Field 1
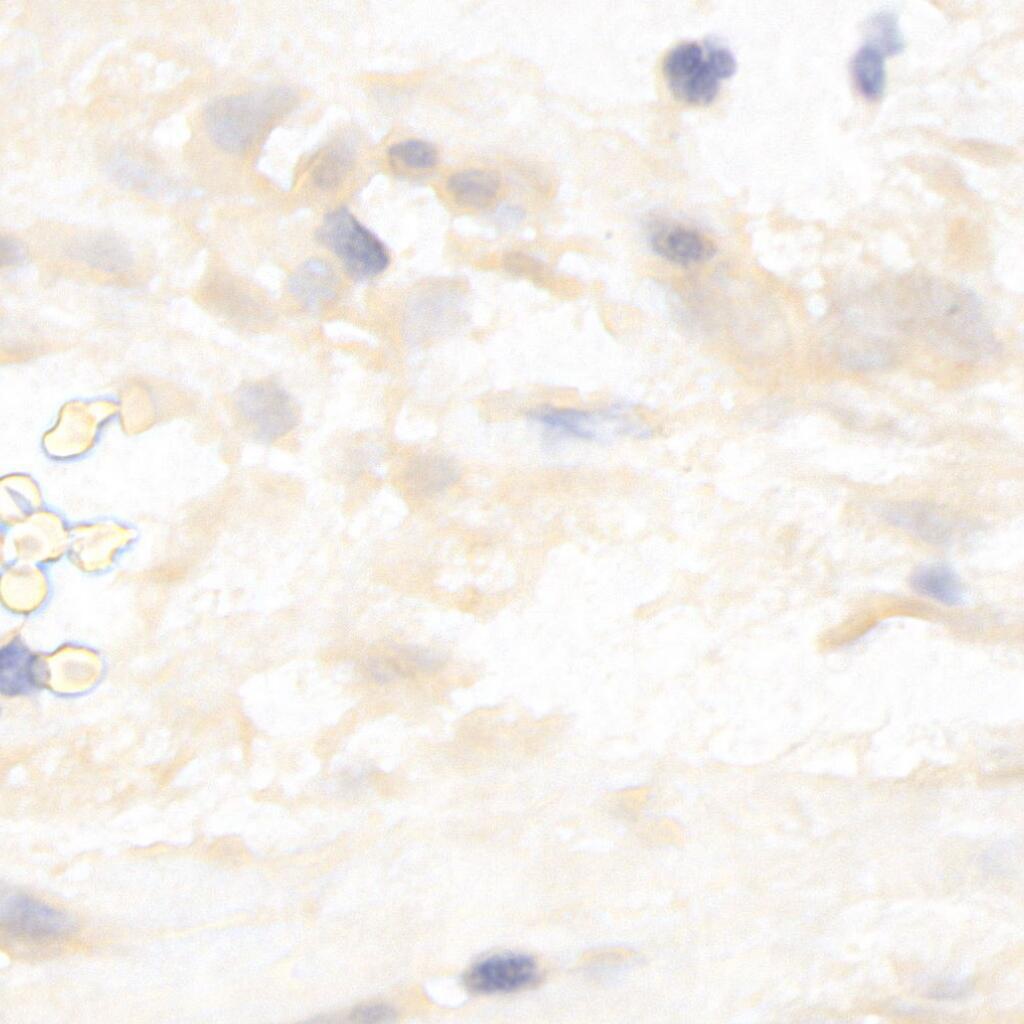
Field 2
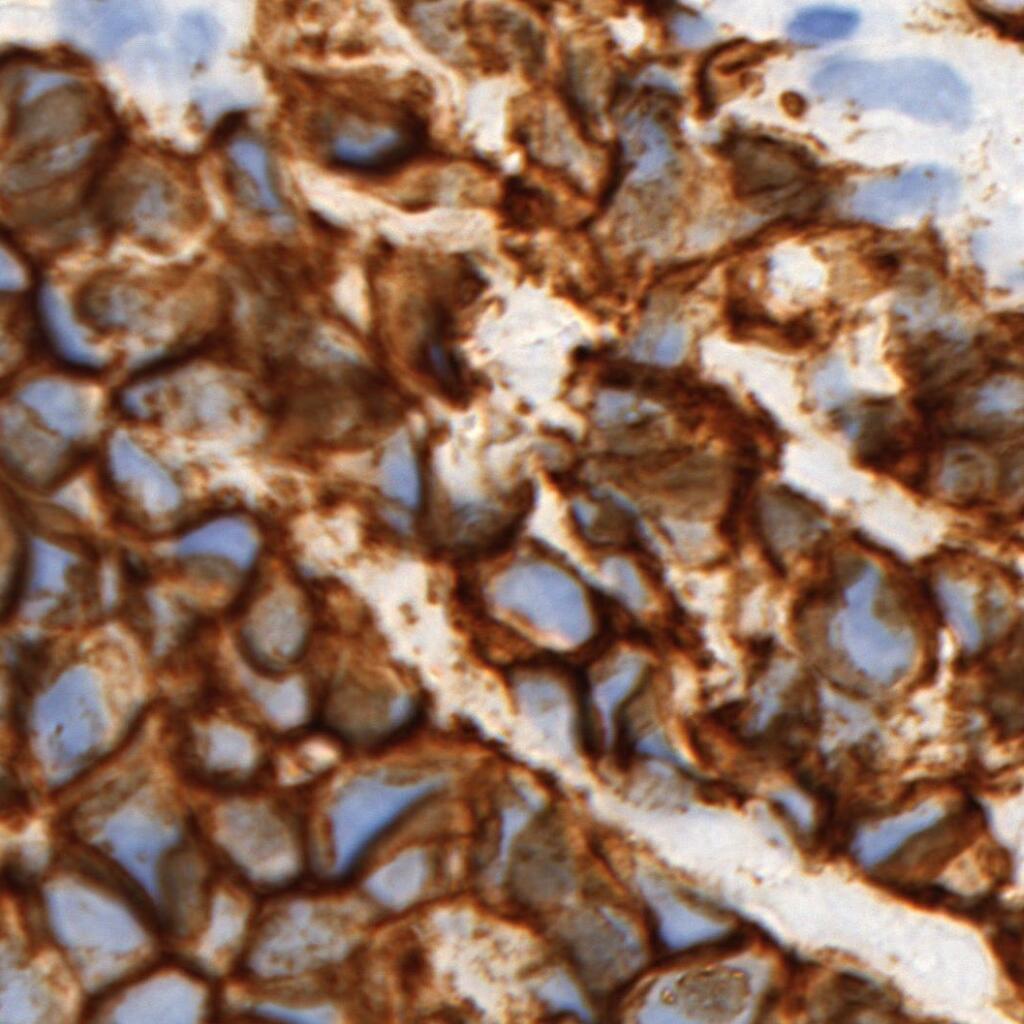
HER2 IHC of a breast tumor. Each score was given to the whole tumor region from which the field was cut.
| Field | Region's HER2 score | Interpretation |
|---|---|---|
| 1 | 0 | negative |
| 2 | 3+ | positive |